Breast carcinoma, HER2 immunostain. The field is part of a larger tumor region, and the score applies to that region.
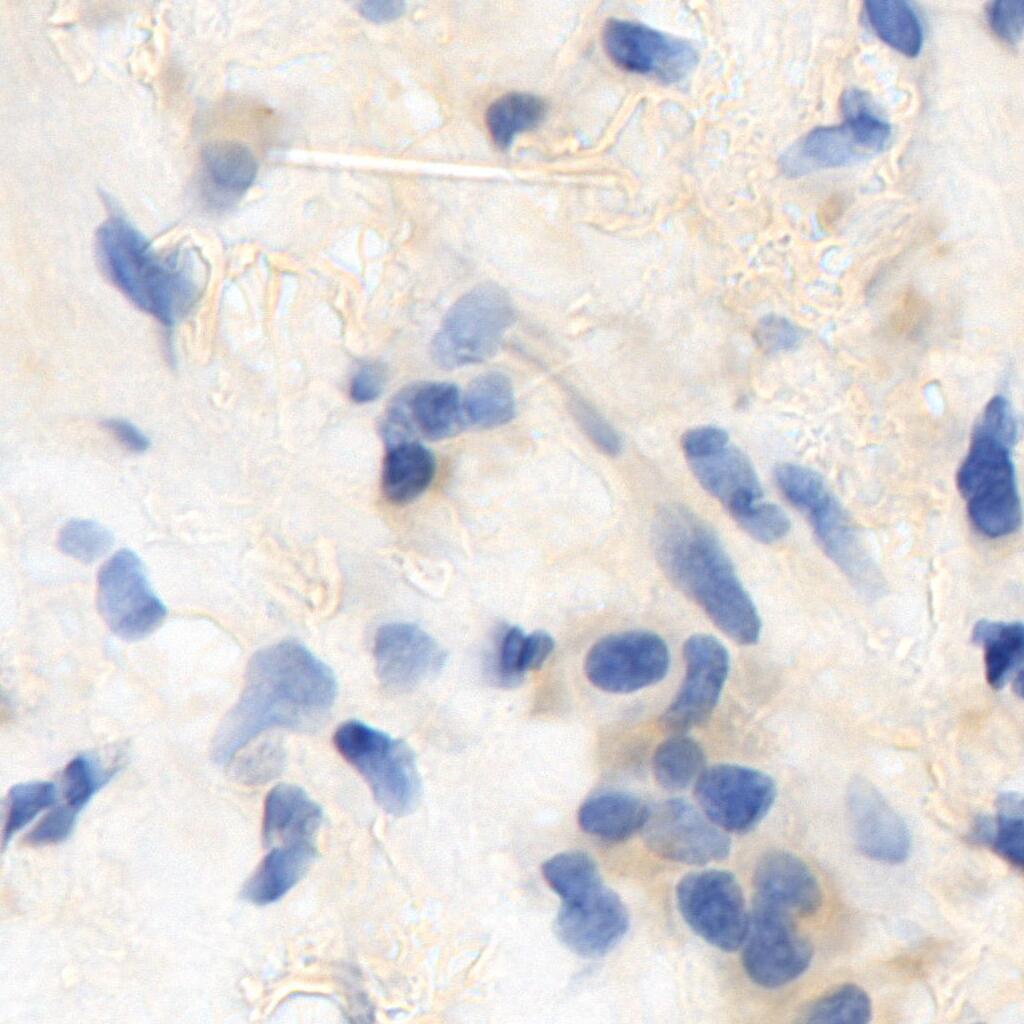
IHC score of the tumor region: 0
Interpretation: negative